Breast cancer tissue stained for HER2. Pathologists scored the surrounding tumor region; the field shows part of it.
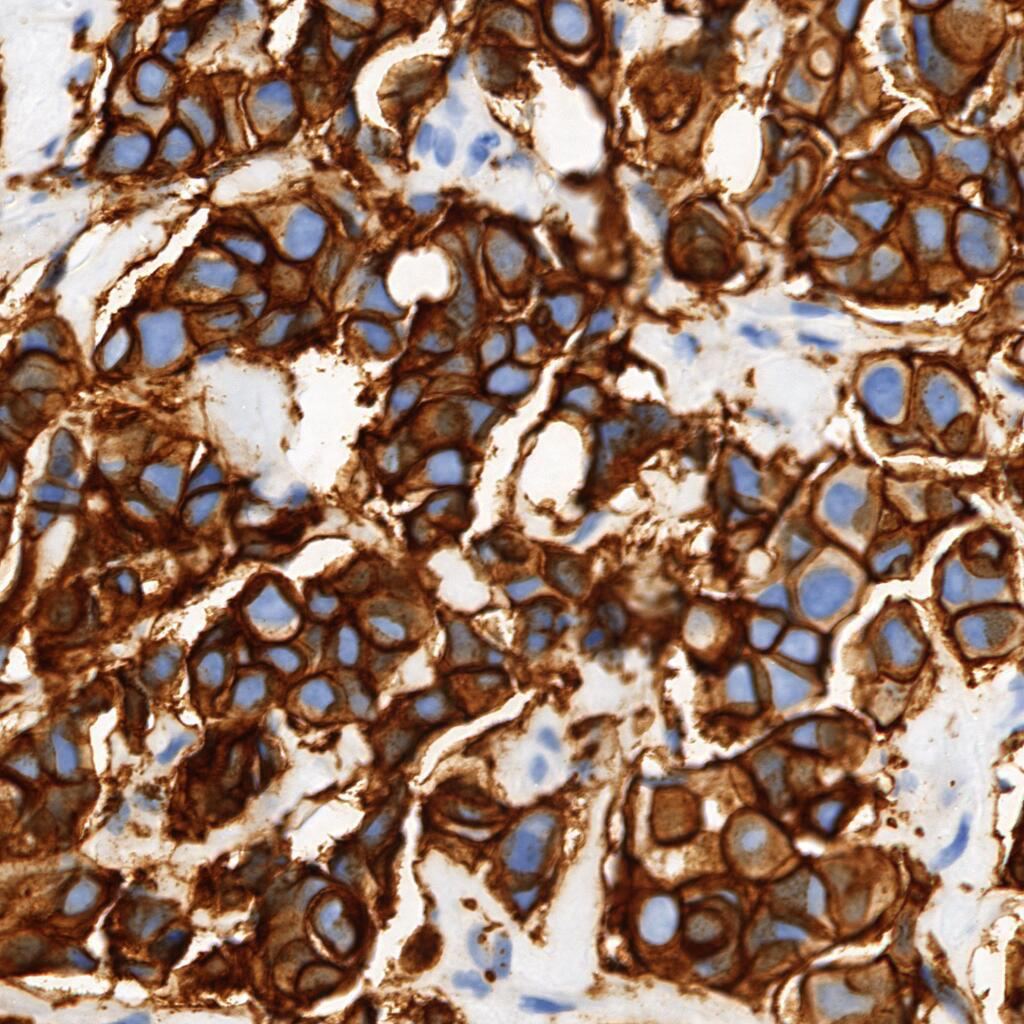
The region scores 3+, which is positive.